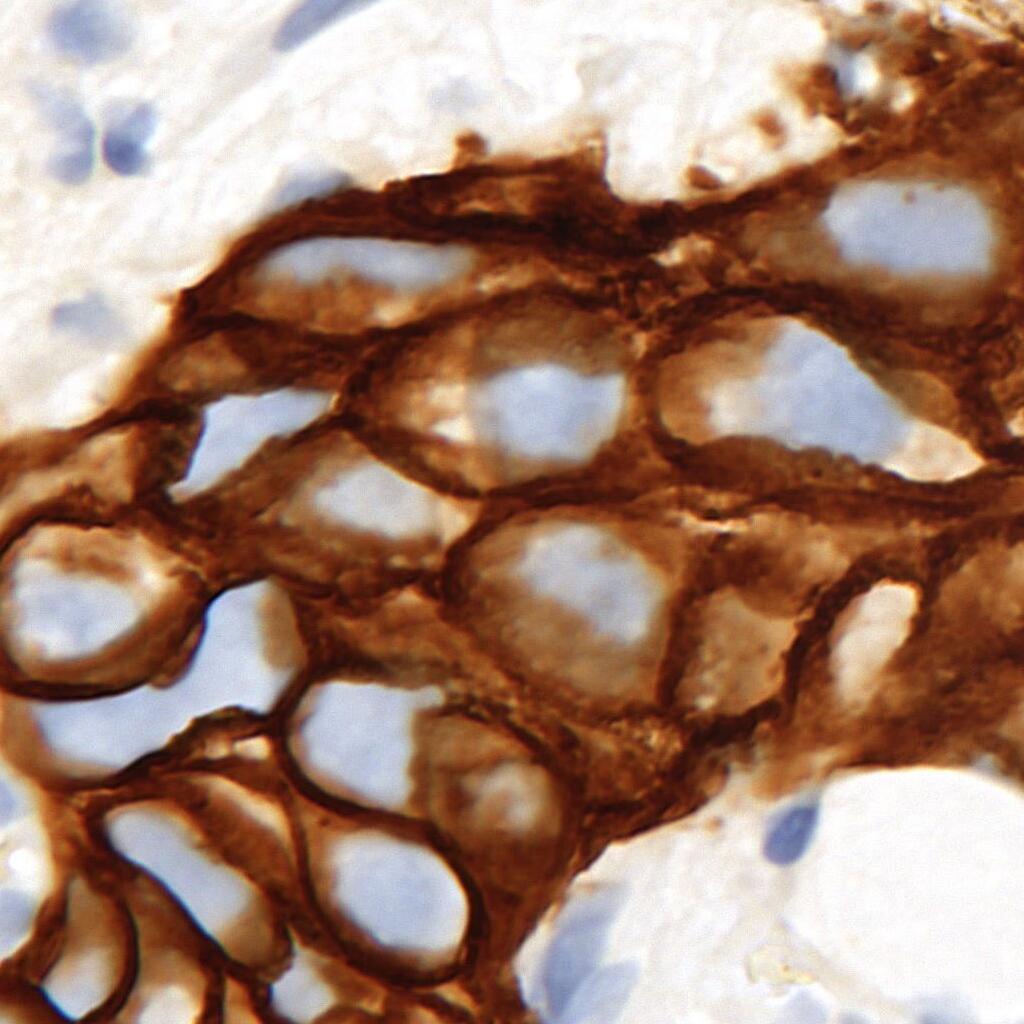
Breast carcinoma, HER2 immunostain.
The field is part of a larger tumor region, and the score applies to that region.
HER2 score of the region: 3+
Interpretation: positive